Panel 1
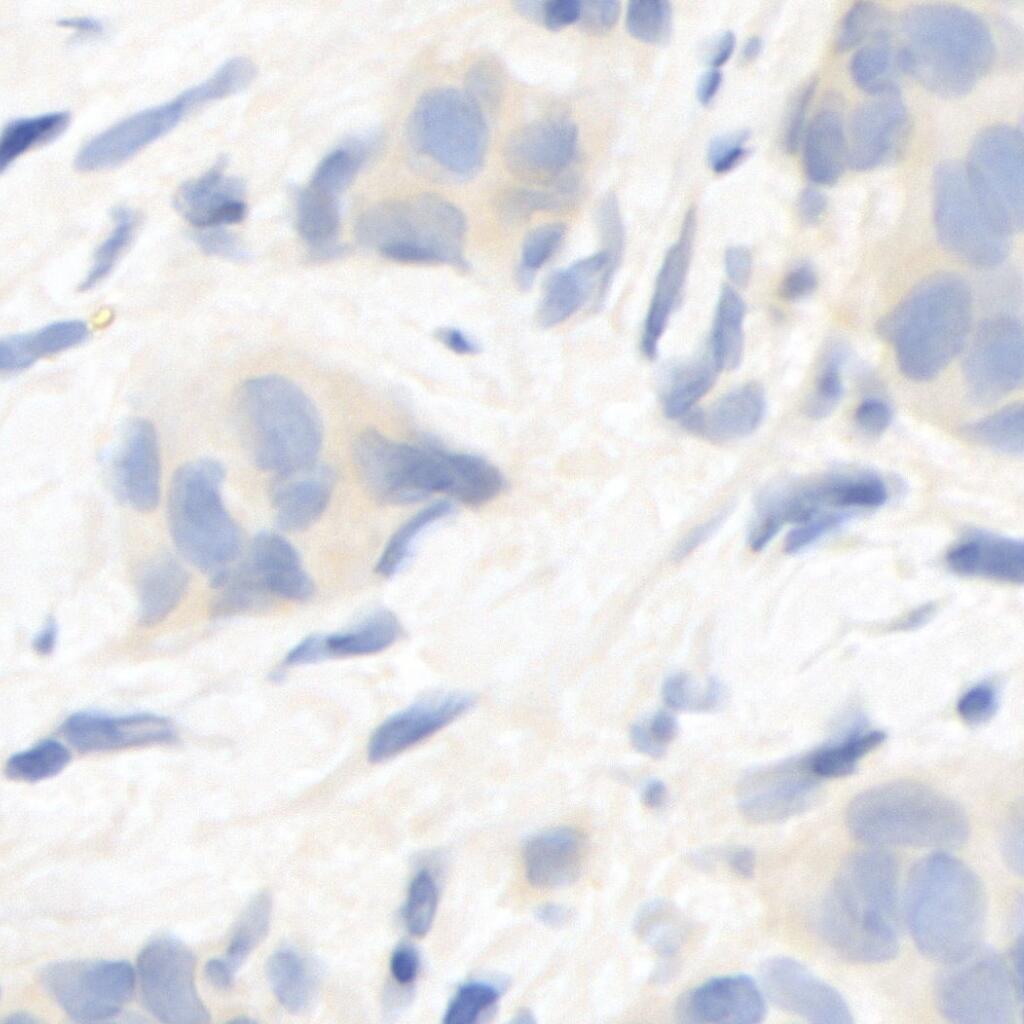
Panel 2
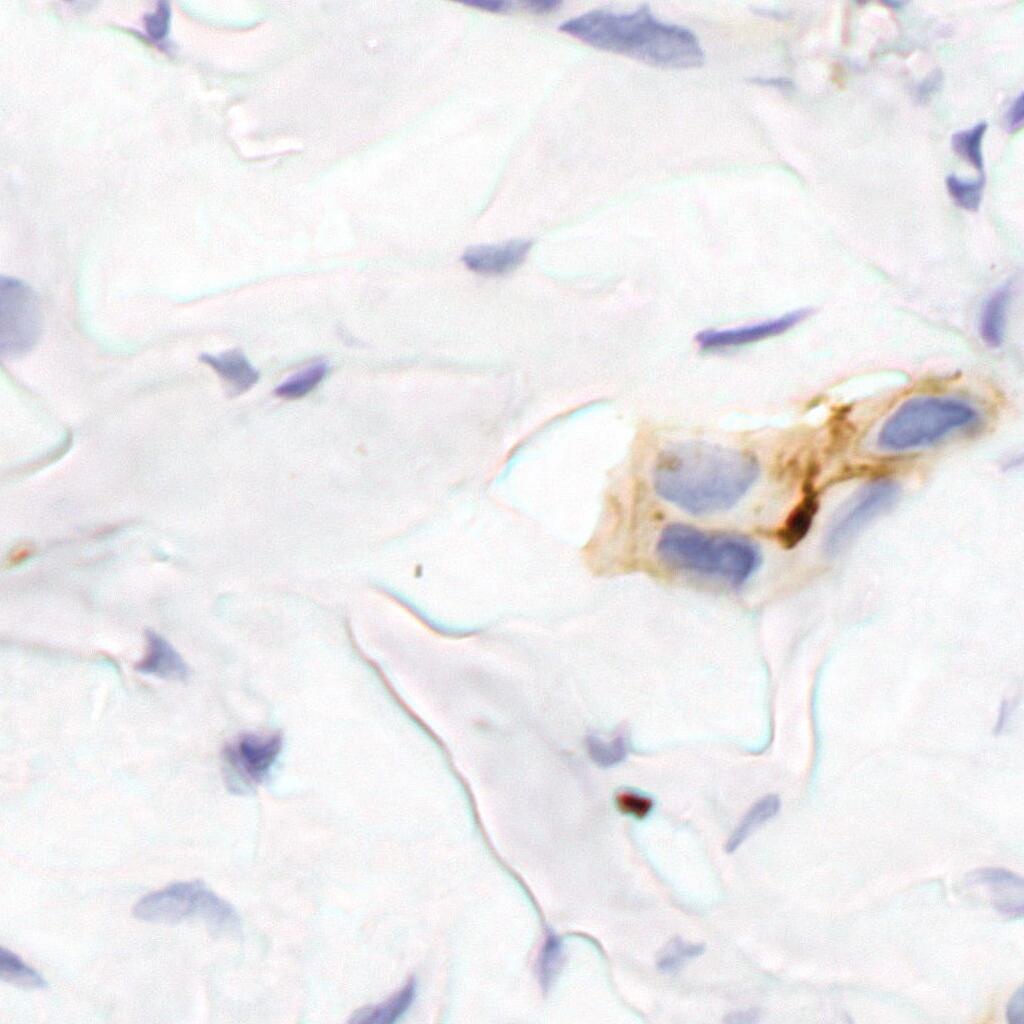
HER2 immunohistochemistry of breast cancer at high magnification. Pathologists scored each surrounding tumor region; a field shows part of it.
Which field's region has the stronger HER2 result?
The region of Panel 2 (1+) scores higher than the region of Panel 1 (0).
Panel 1: negative.
Panel 2: negative.